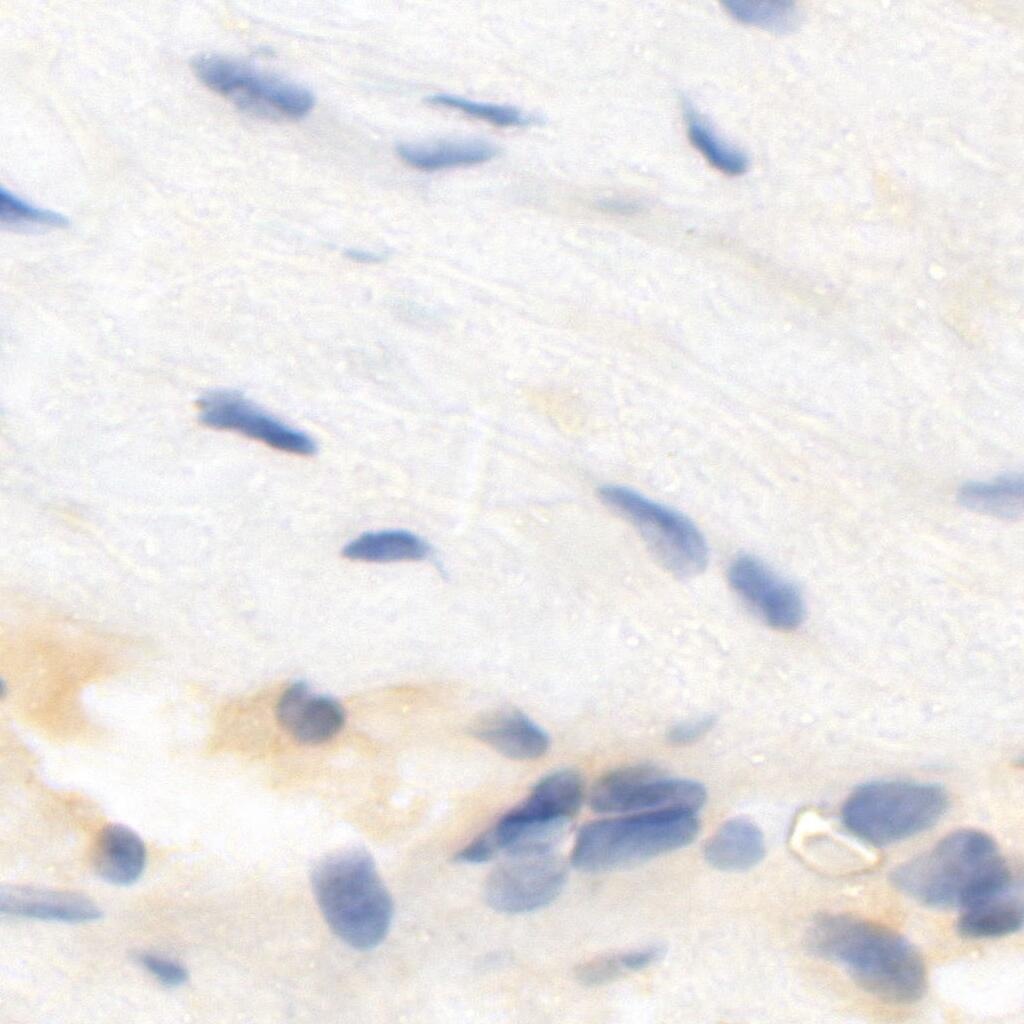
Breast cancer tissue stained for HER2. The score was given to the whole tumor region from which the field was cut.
Region's HER2 IHC score: 0 (negative).